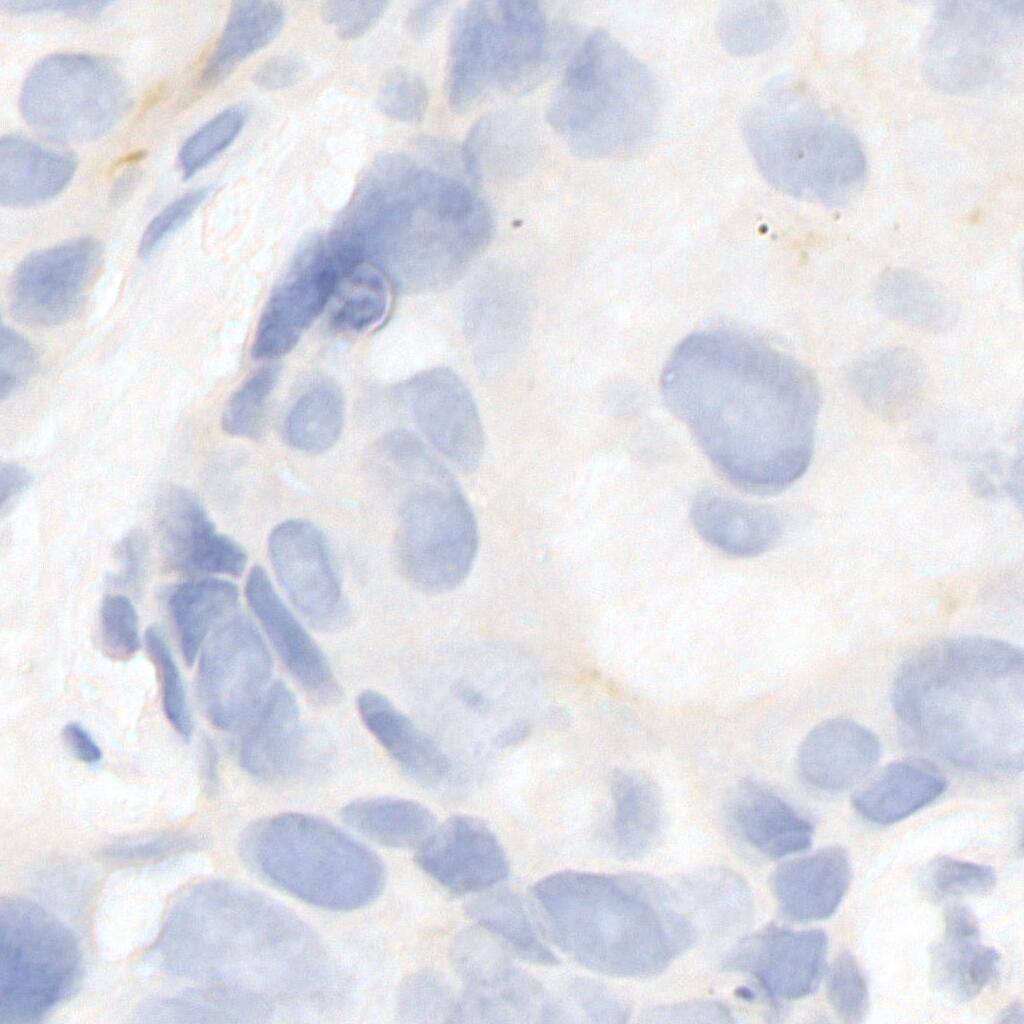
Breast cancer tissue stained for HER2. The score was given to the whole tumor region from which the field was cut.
HER2 score of the region: 0
Interpretation: negative